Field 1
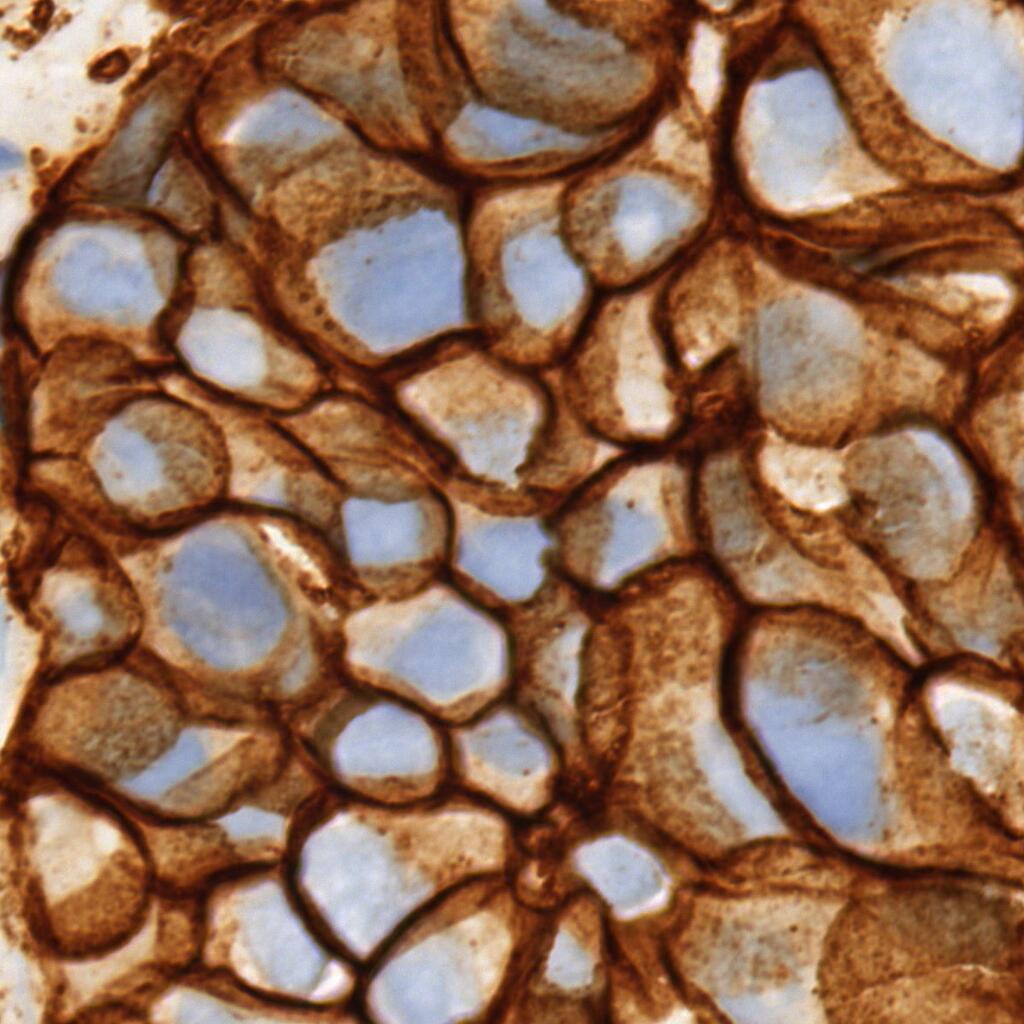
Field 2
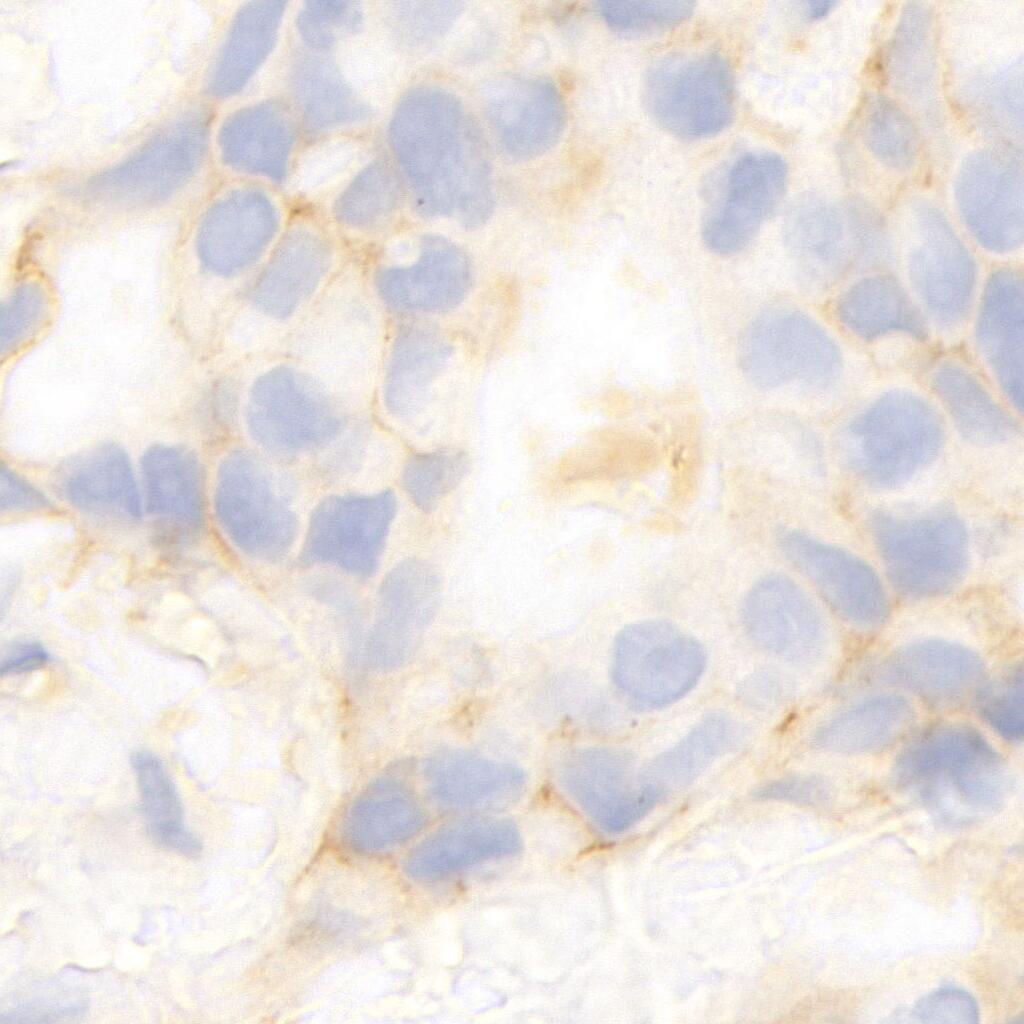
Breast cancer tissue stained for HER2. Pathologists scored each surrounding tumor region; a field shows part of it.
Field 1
HER2 score of the region: 3+, positive. A patient's HER2 score is read over the whole tumor, not one field.
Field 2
The region scores 1+, a score defined as faint or weak, incomplete membrane staining. The result is negative.